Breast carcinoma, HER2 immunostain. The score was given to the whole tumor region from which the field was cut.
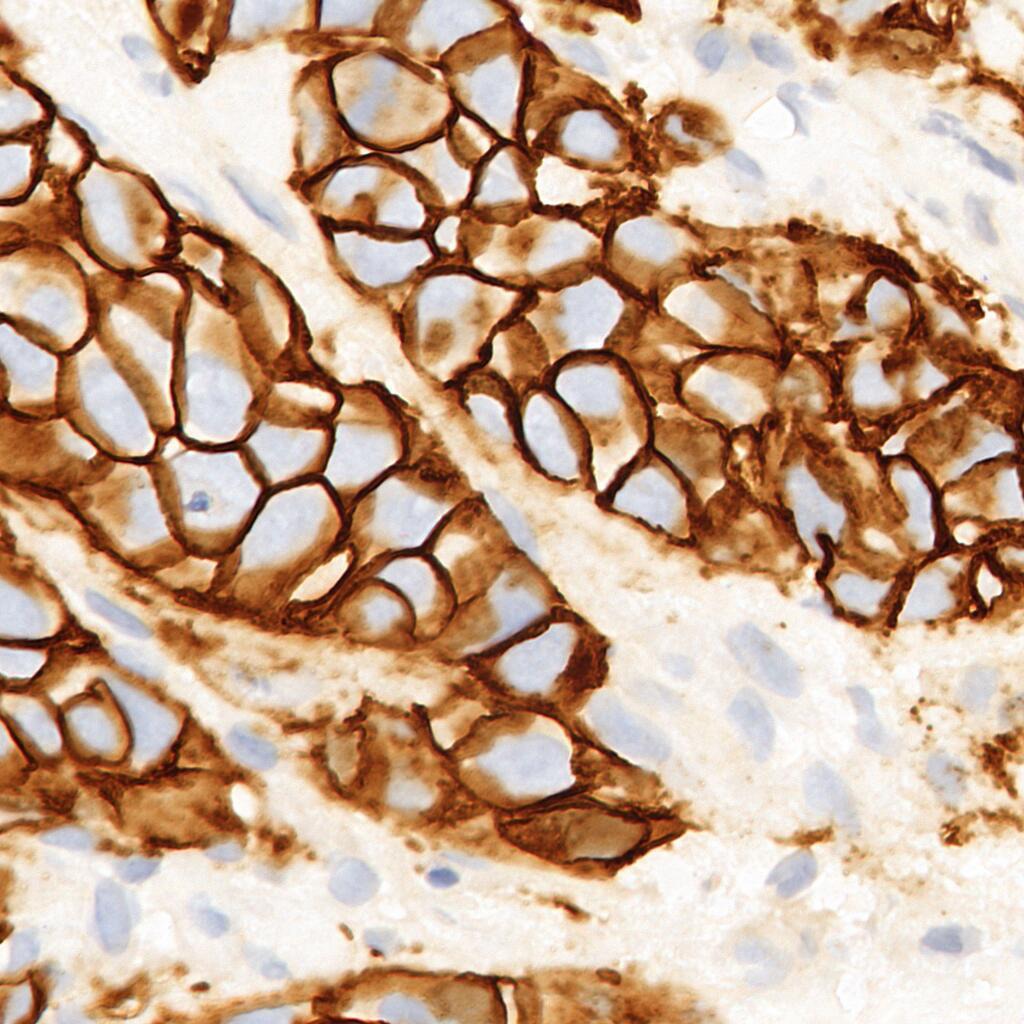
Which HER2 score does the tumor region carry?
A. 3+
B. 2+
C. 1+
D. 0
A. 3+